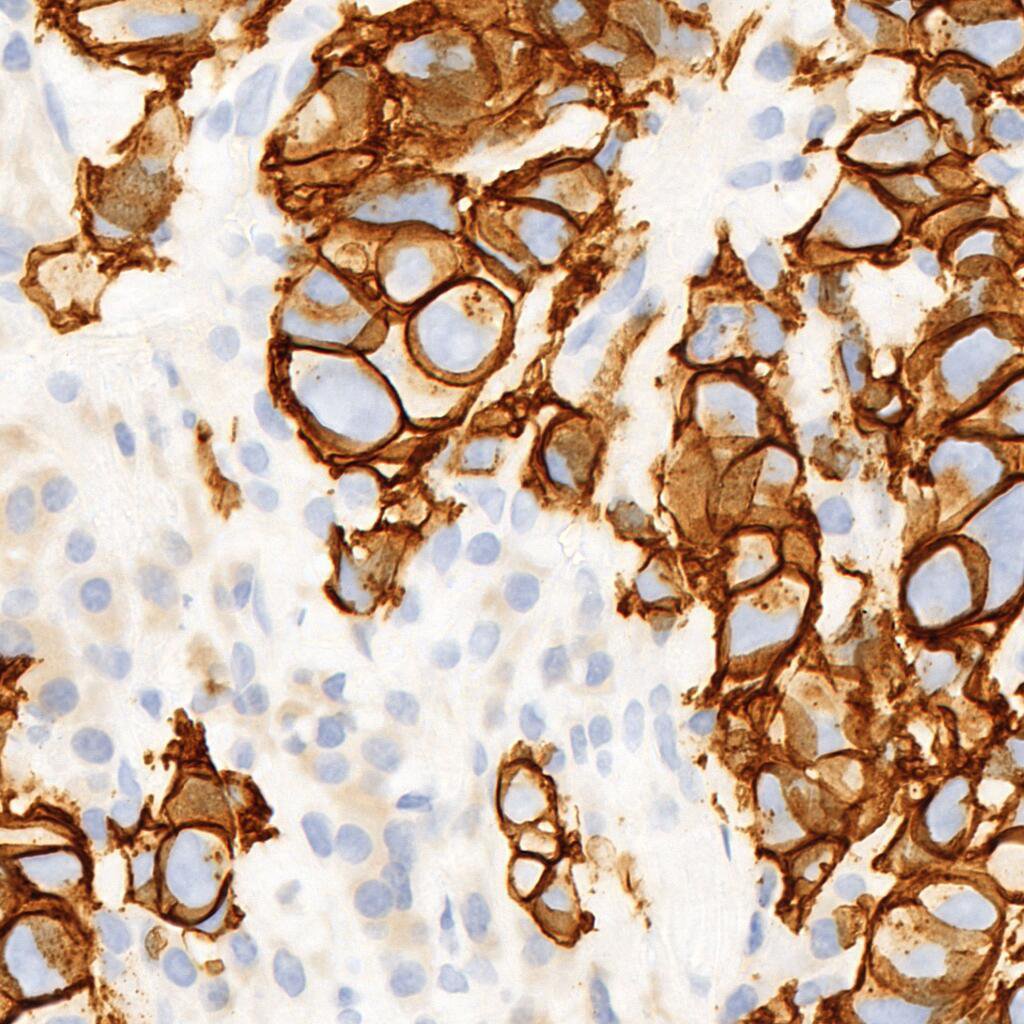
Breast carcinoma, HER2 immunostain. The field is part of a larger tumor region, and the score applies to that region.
The region scores 3+, which is positive.